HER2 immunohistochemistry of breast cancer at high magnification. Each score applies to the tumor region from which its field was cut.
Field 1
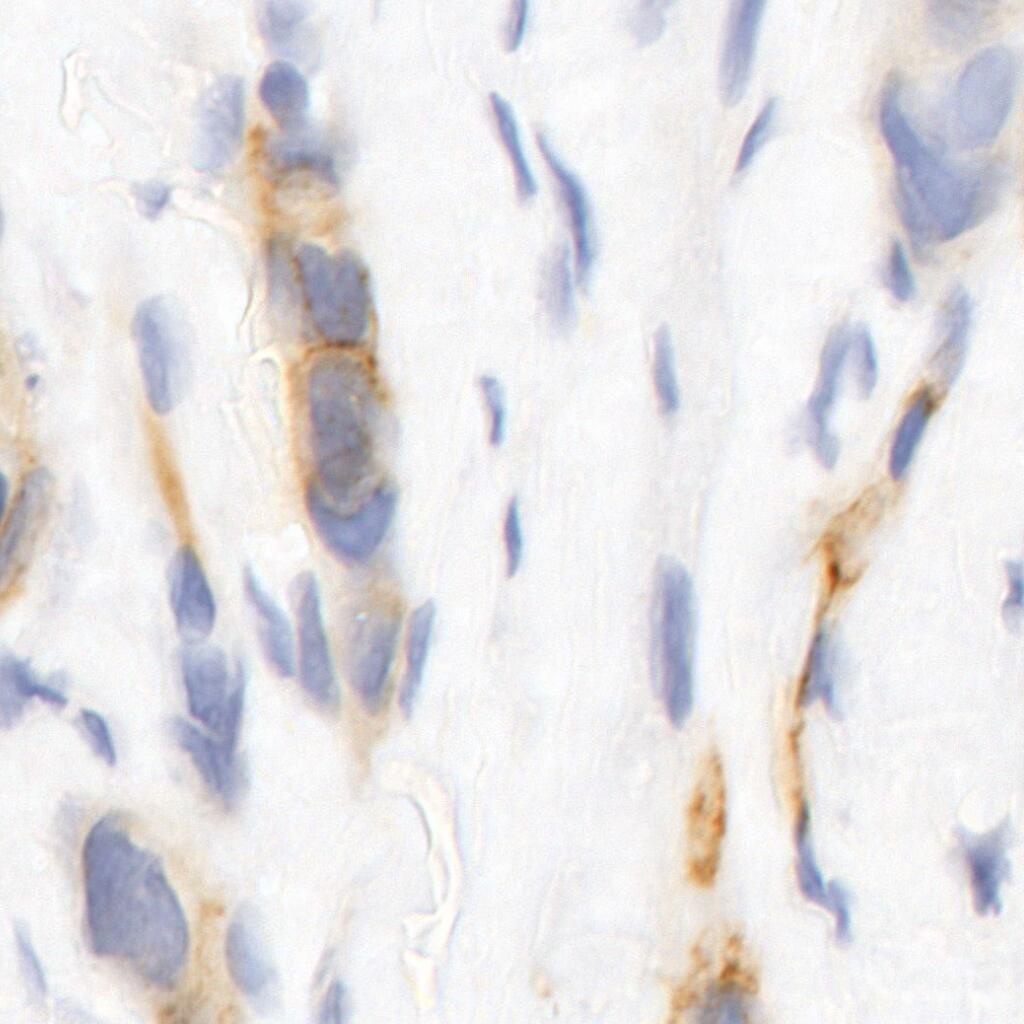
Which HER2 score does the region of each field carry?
The region scores 1+, a score defined as faint or weak, incomplete membrane staining. The result is negative.
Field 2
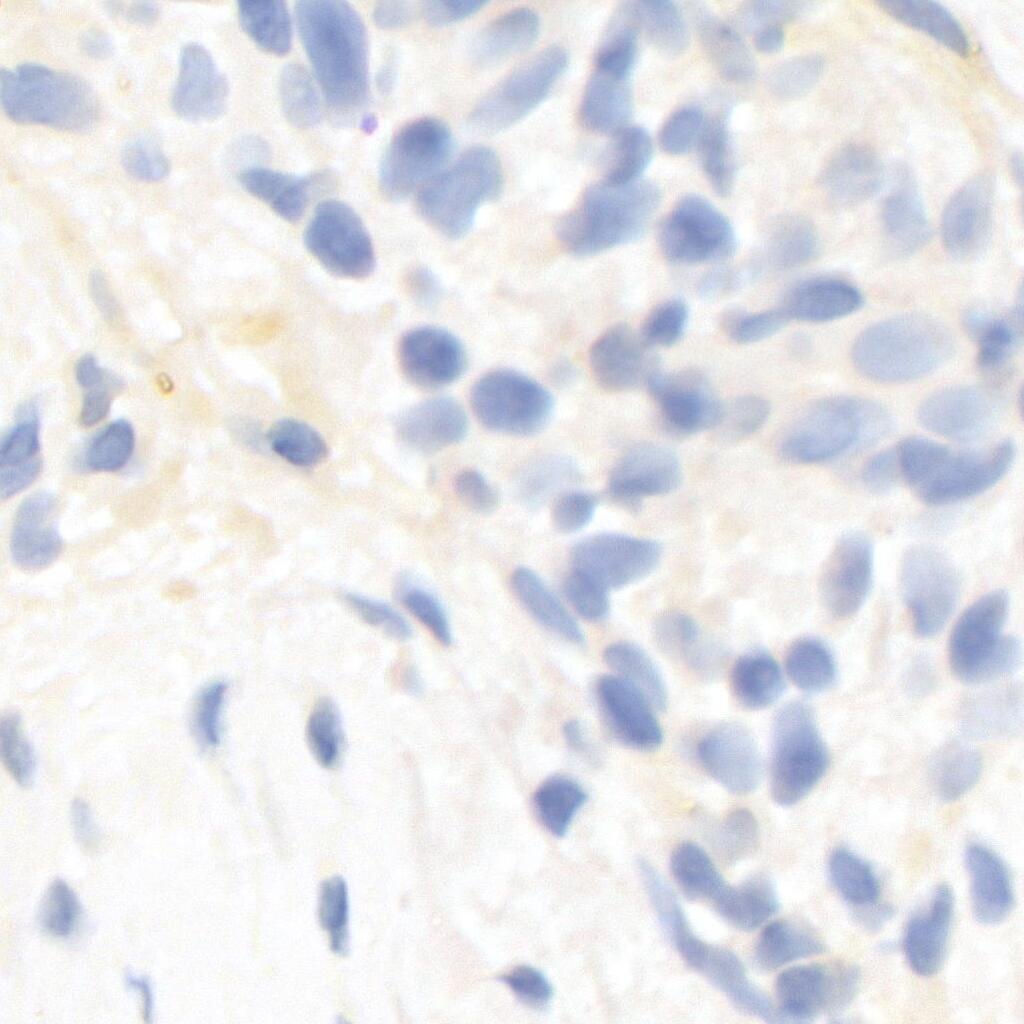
Region's HER2 IHC score: 0, negative.